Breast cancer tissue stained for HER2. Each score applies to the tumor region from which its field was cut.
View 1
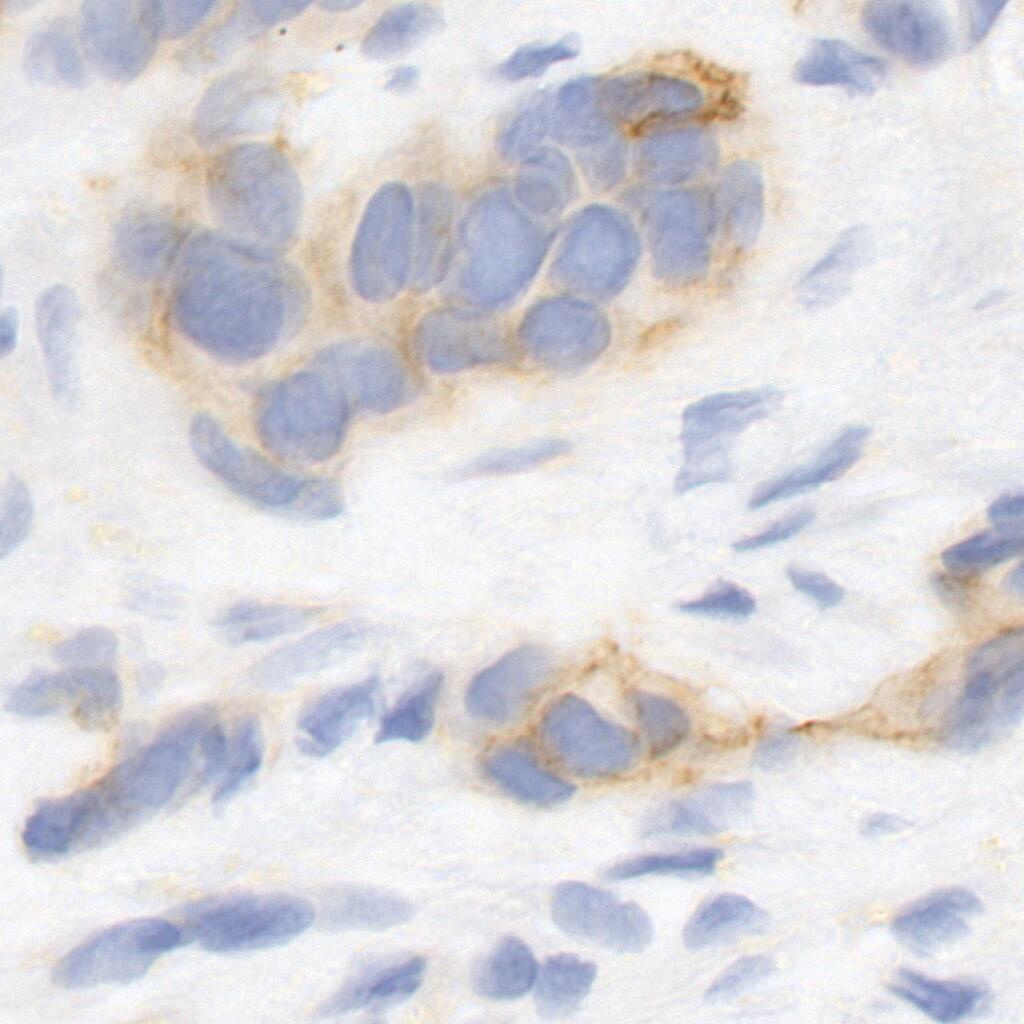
Region's HER2 IHC score: 1+
Interpretation: negative
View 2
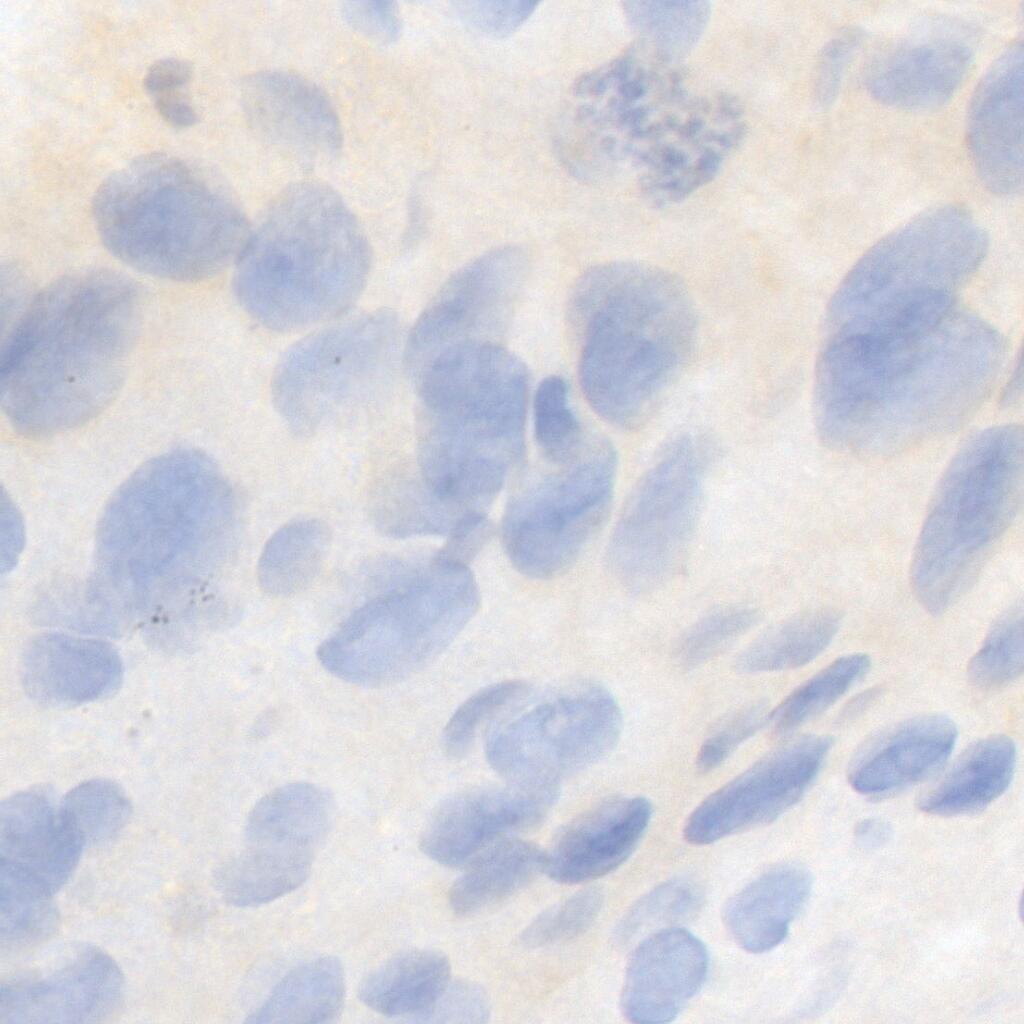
Region's HER2 IHC score: 0
Interpretation: negative
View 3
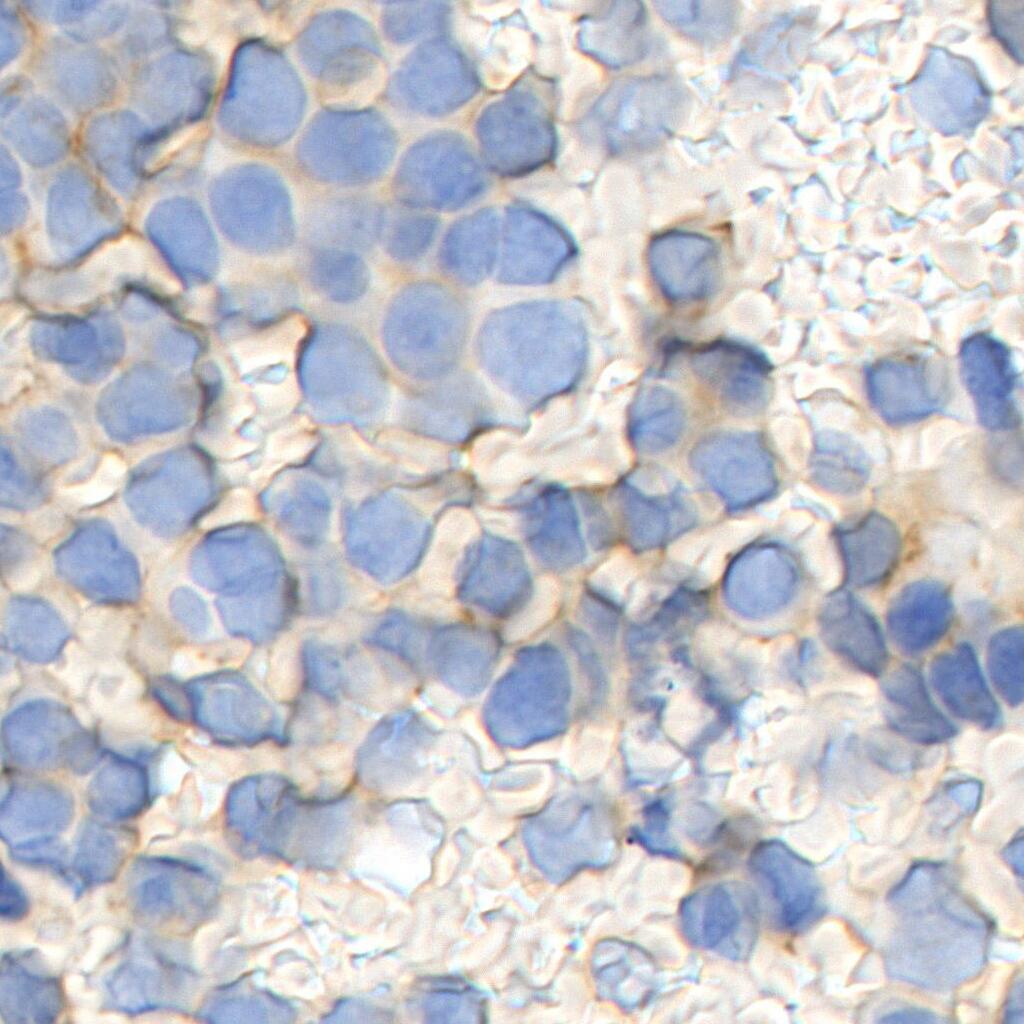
HER2 score of the region: 1+
Interpretation: negative
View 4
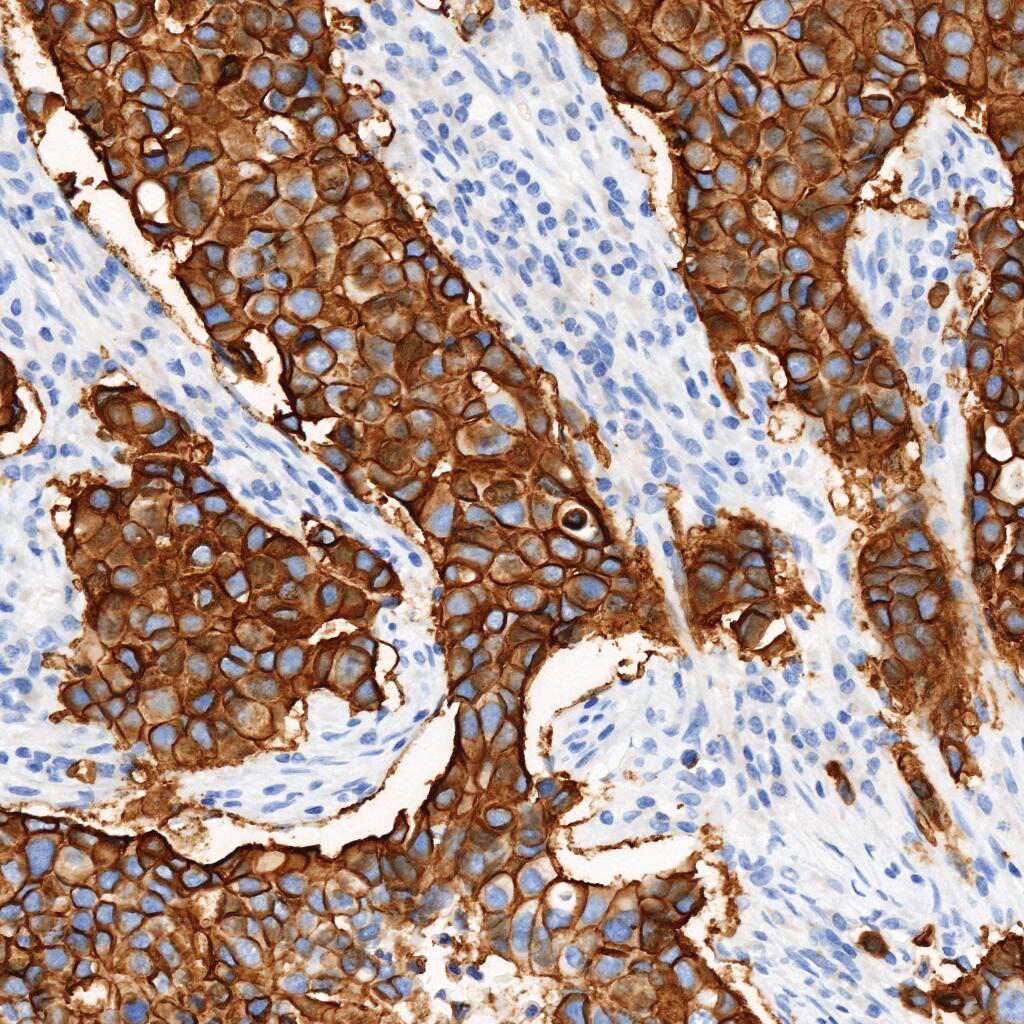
HER2 score of the region: 3+
Interpretation: positive